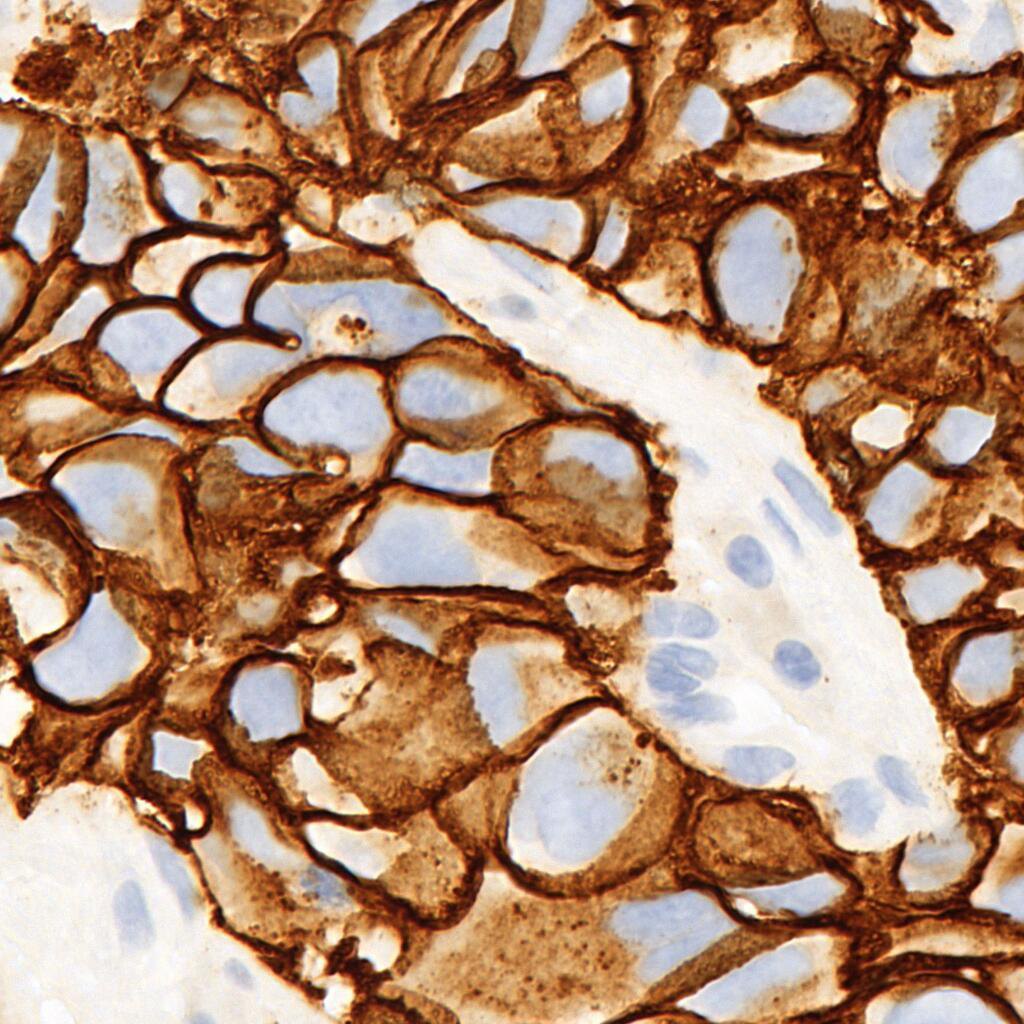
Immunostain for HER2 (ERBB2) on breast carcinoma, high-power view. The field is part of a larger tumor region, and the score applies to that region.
Region's HER2 IHC score: 3+ (positive).